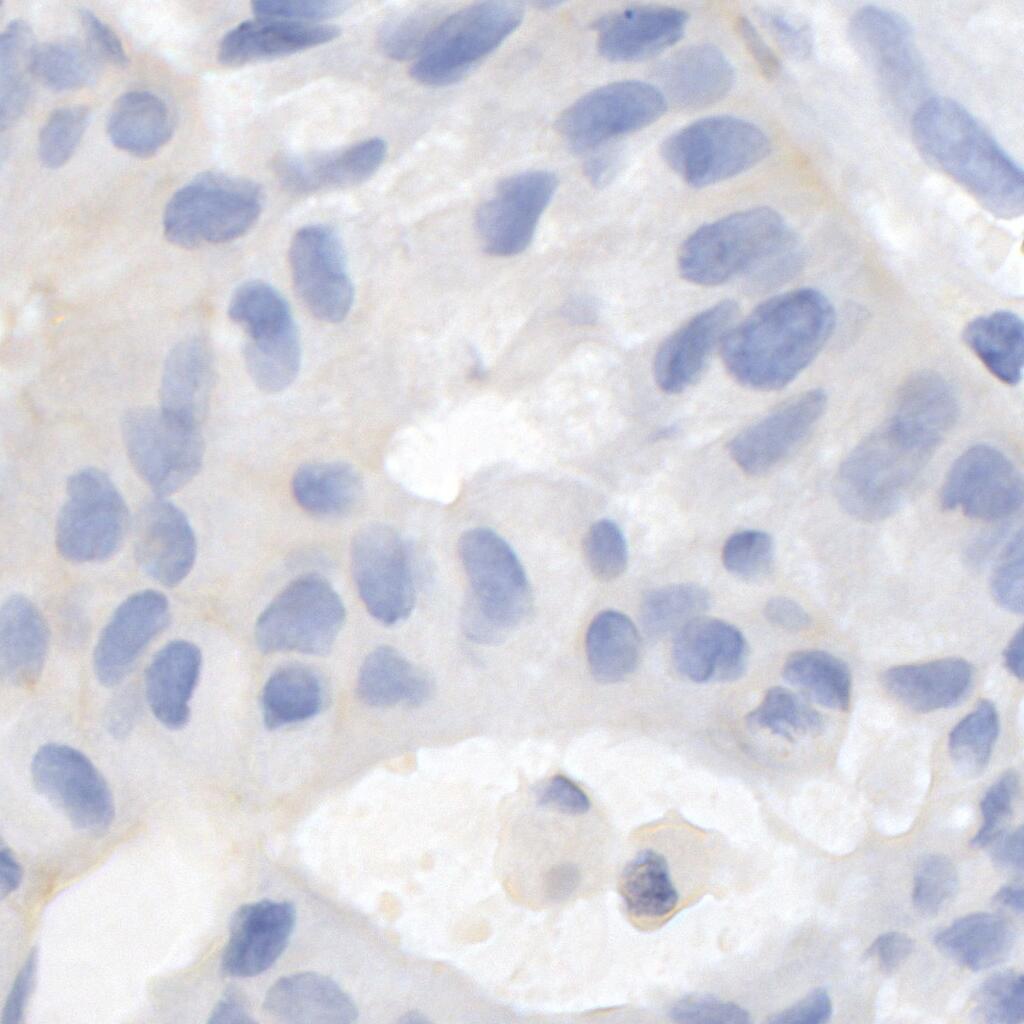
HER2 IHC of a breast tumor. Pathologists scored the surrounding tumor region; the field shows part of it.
The region scores 0, which is negative.